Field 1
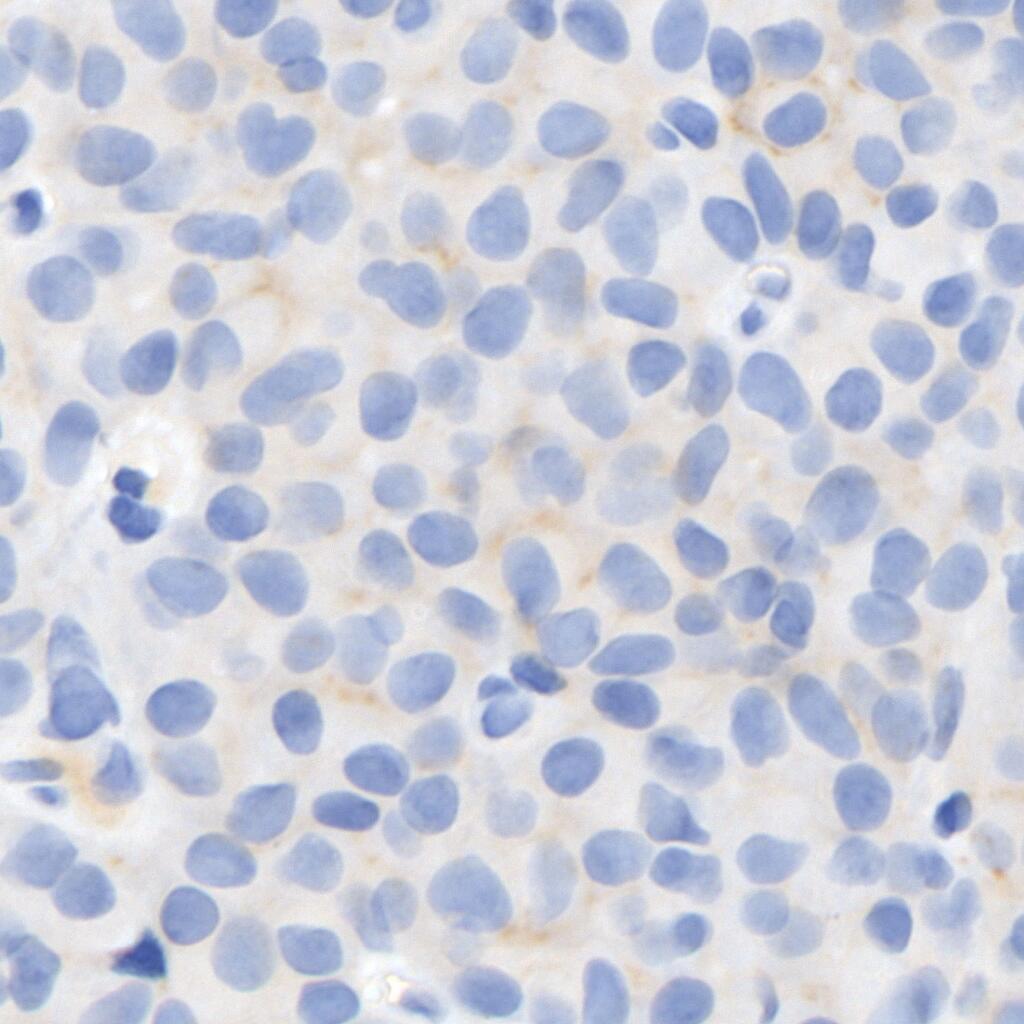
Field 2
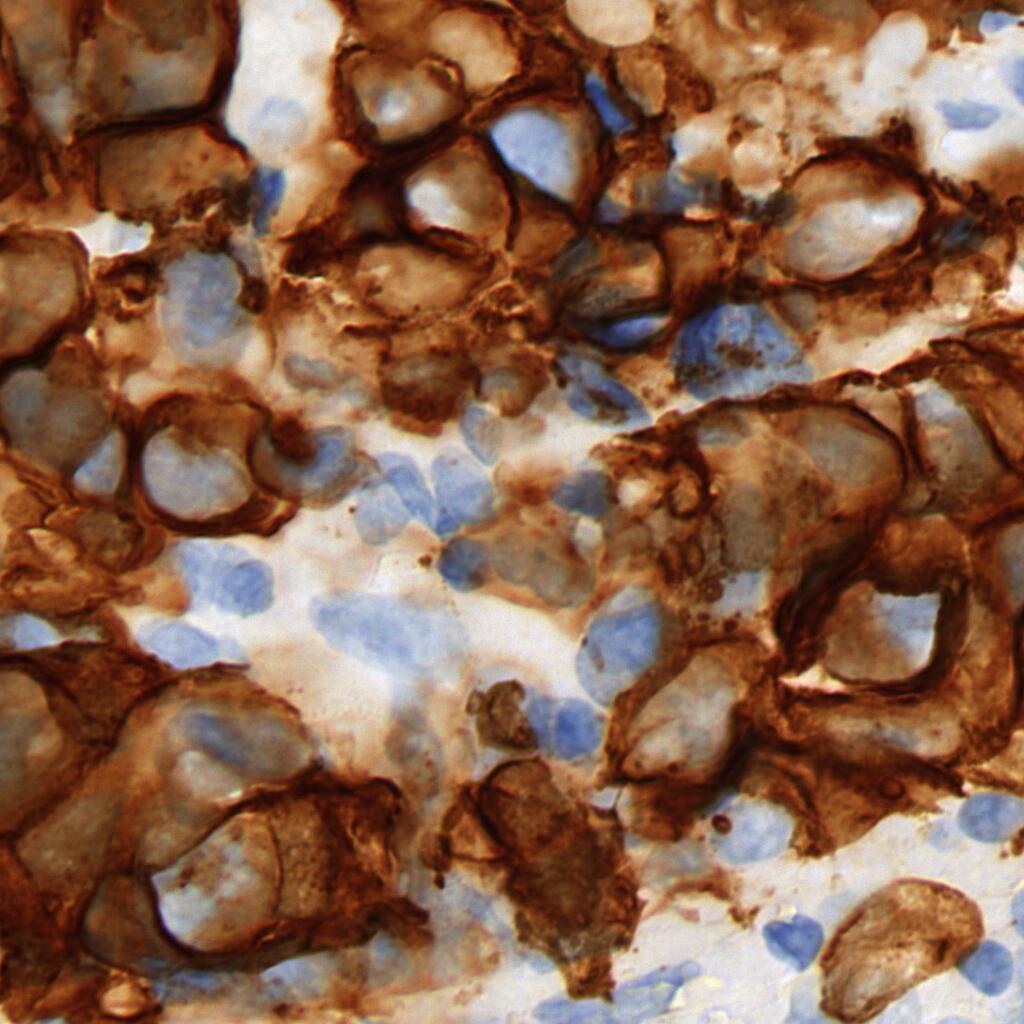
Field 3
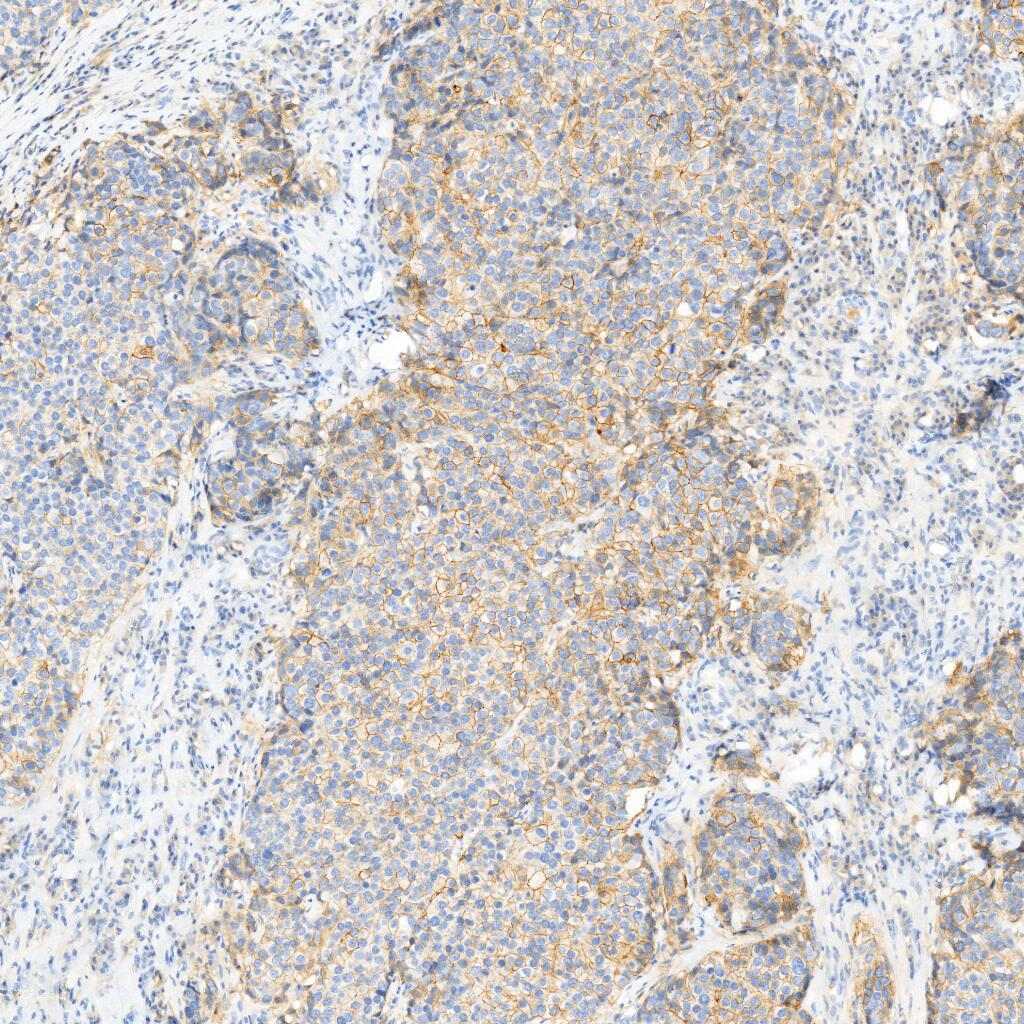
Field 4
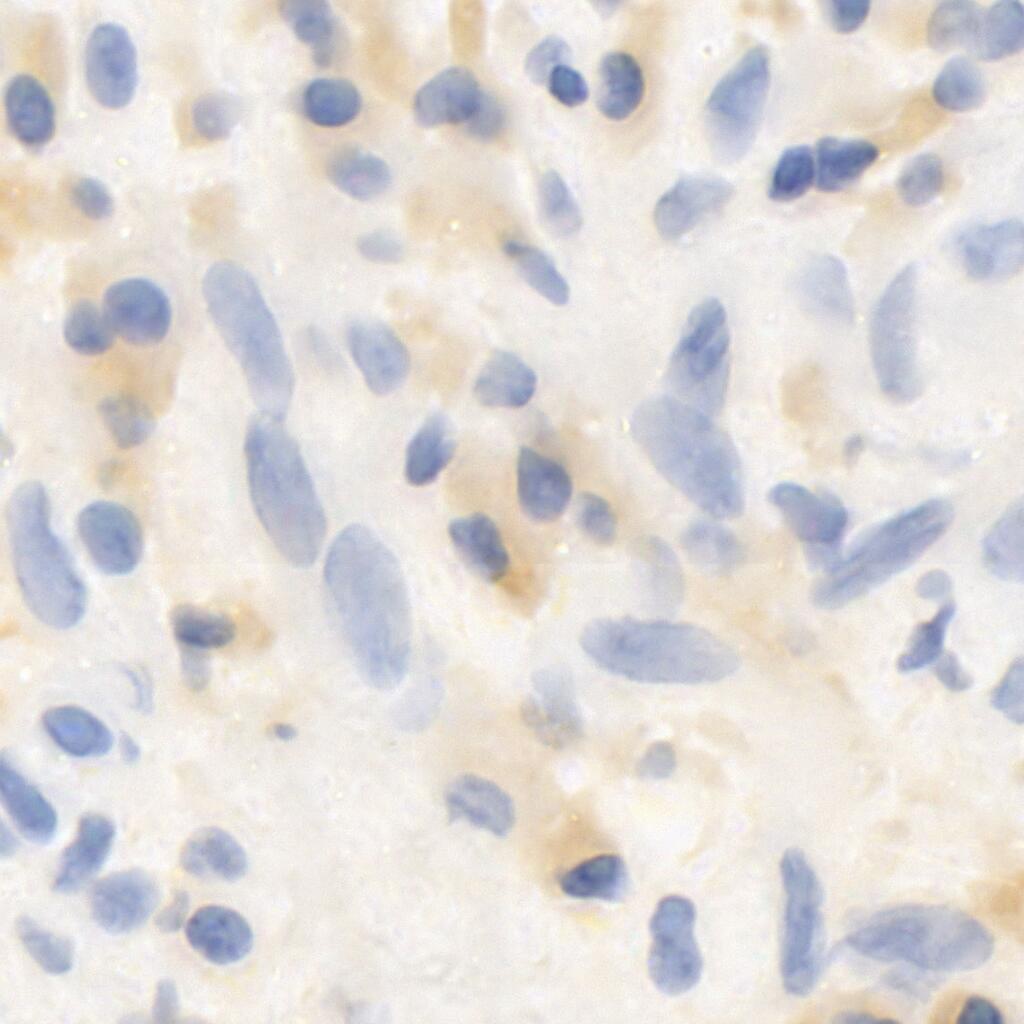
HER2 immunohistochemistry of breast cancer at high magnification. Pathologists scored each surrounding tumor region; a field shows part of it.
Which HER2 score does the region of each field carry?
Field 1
The region scores 0, which is negative. A patient's HER2 score is read over the whole tumor, not one field.
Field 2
HER2 score of the region: 3+, positive.
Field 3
The region scores 2+, a score defined as weak to moderate complete membrane staining in more than 10% of tumor cells. The result is equivocal.
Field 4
IHC score of the tumor region: 1+, negative.